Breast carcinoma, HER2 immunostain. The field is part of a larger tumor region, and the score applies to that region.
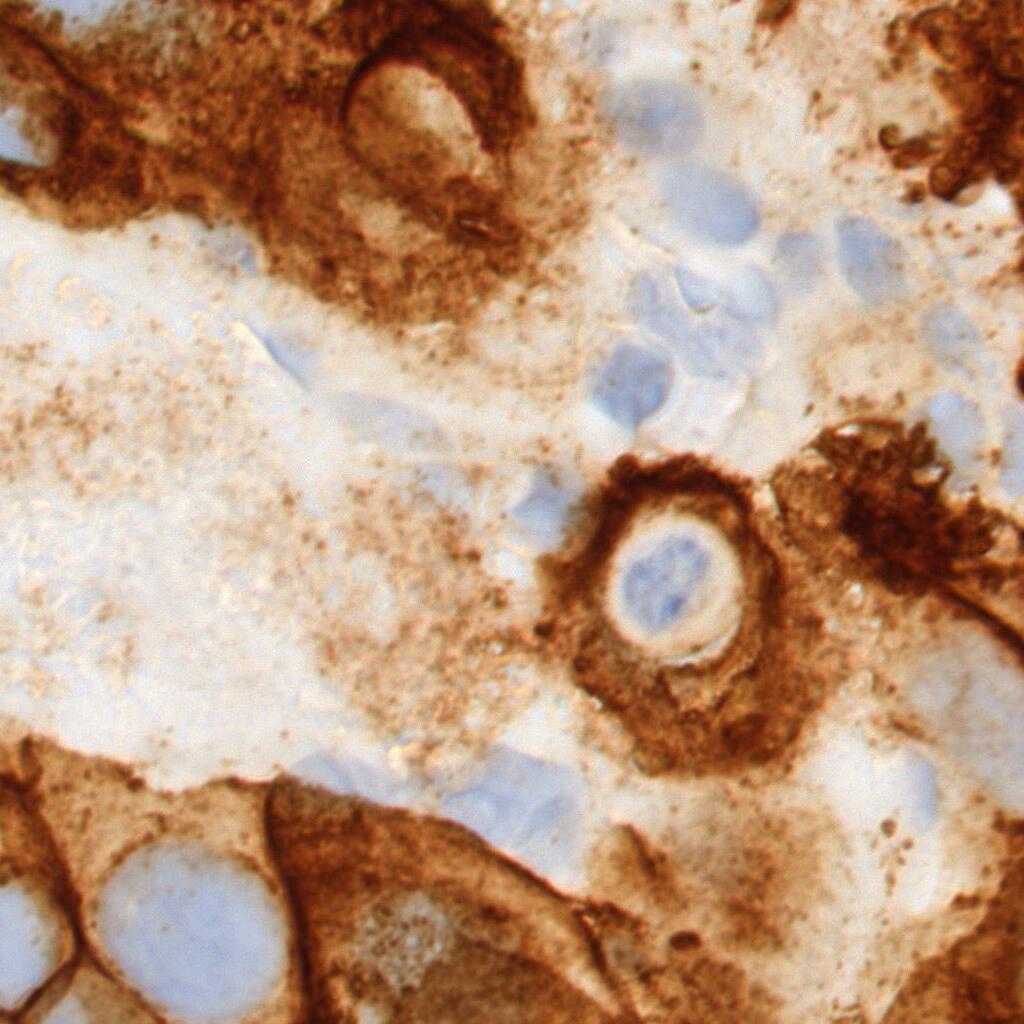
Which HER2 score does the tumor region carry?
The region is positive for HER2 by immunohistochemistry (score 3+). One field does not decide a patient's score, which is read over all tumor cells in the specimen.